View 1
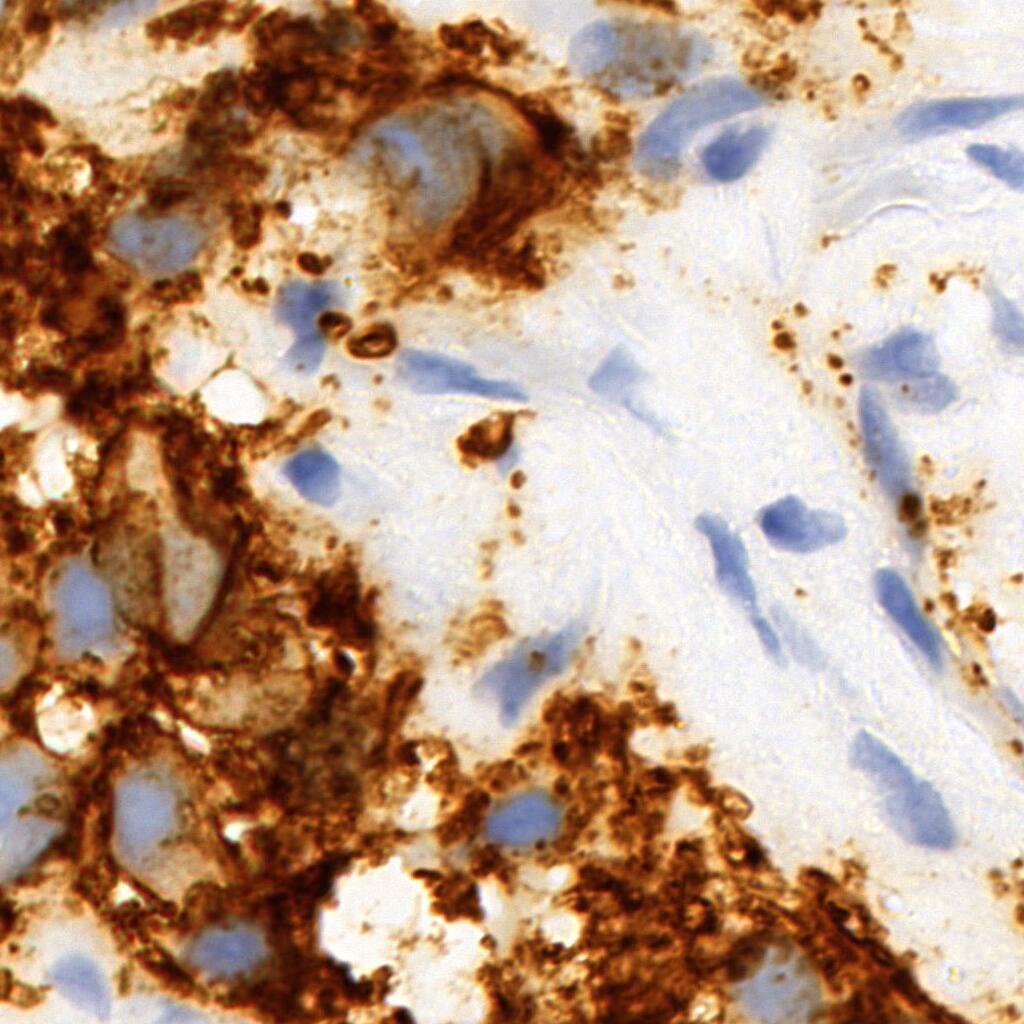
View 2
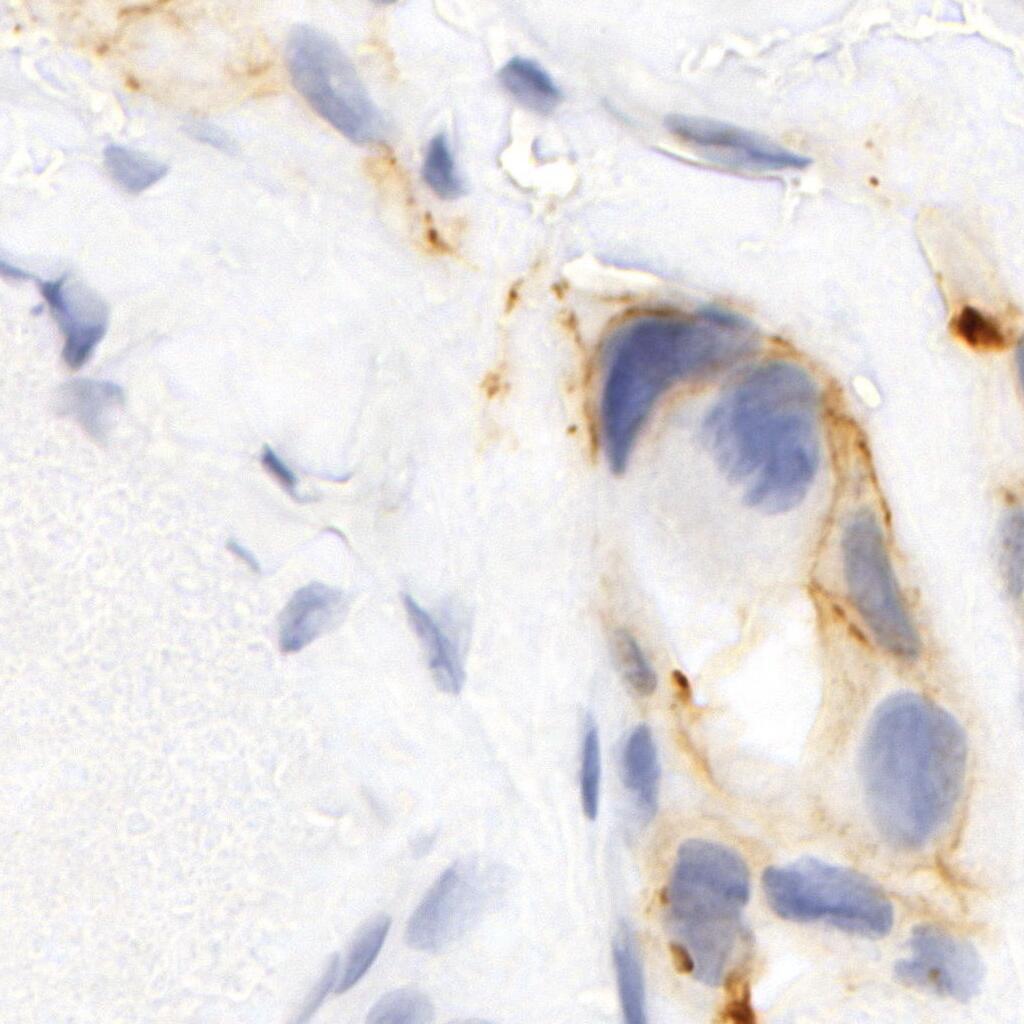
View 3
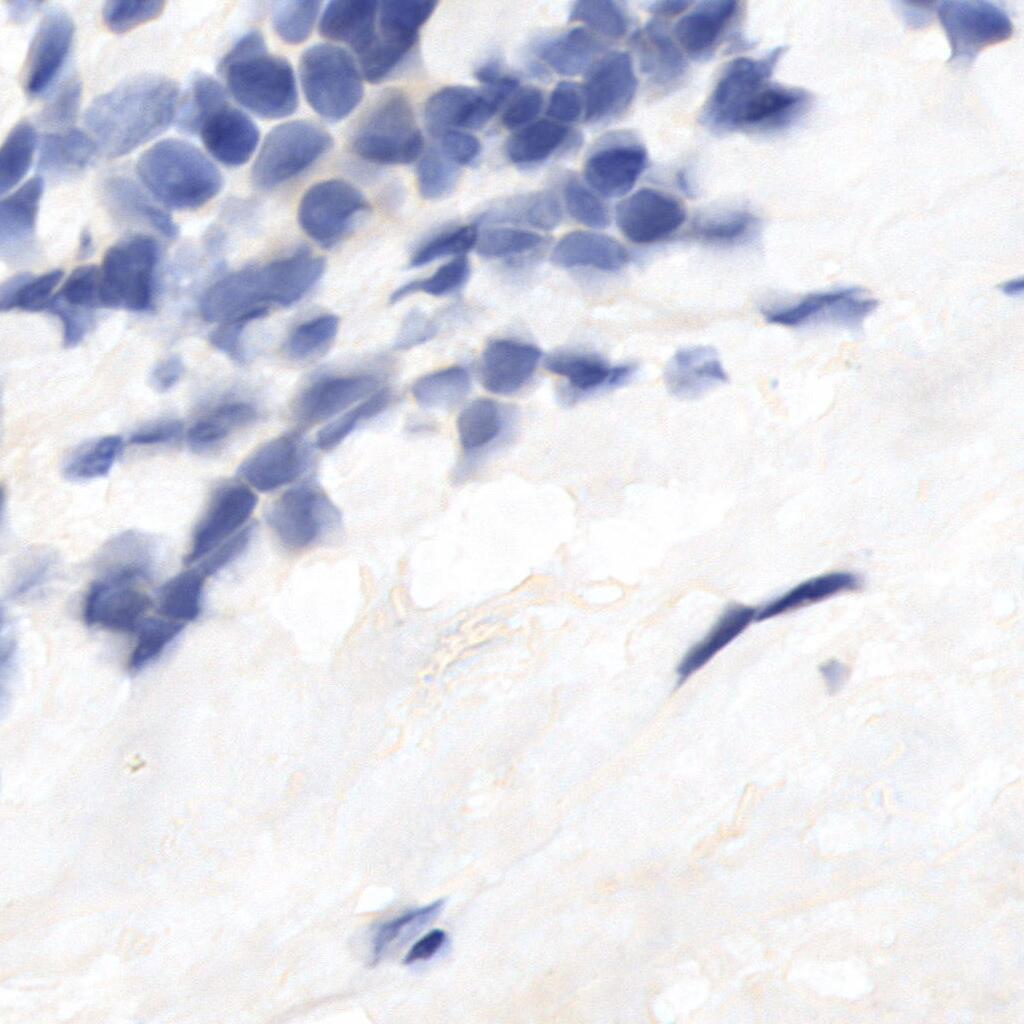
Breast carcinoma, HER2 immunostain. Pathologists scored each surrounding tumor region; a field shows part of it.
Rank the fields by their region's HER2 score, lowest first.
View 3 (0), View 2 (1+), View 1 (3+).
View 1: positive.
View 2: negative.
View 3: negative.